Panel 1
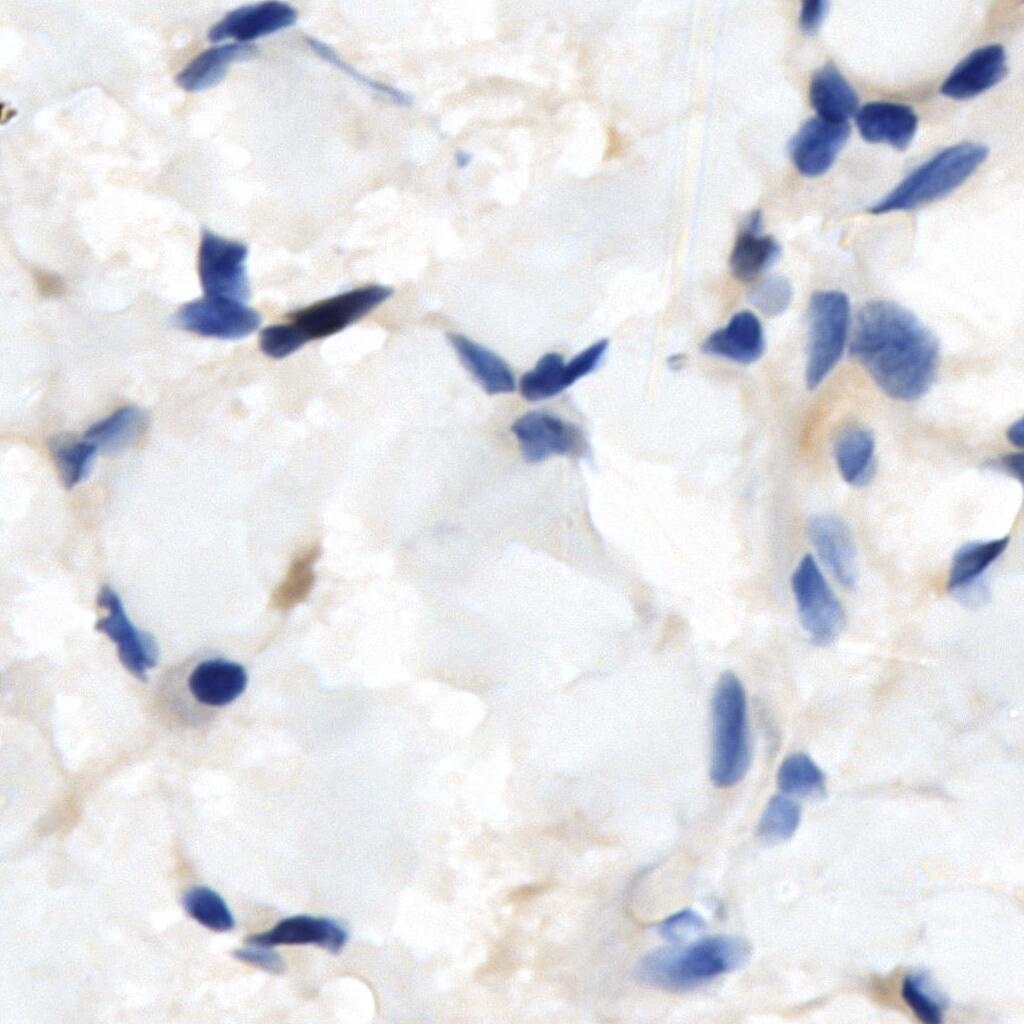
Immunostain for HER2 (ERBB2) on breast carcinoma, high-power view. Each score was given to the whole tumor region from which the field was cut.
HER2 score of the region: 0 (negative). A patient's HER2 score is read over the whole tumor, not one field.
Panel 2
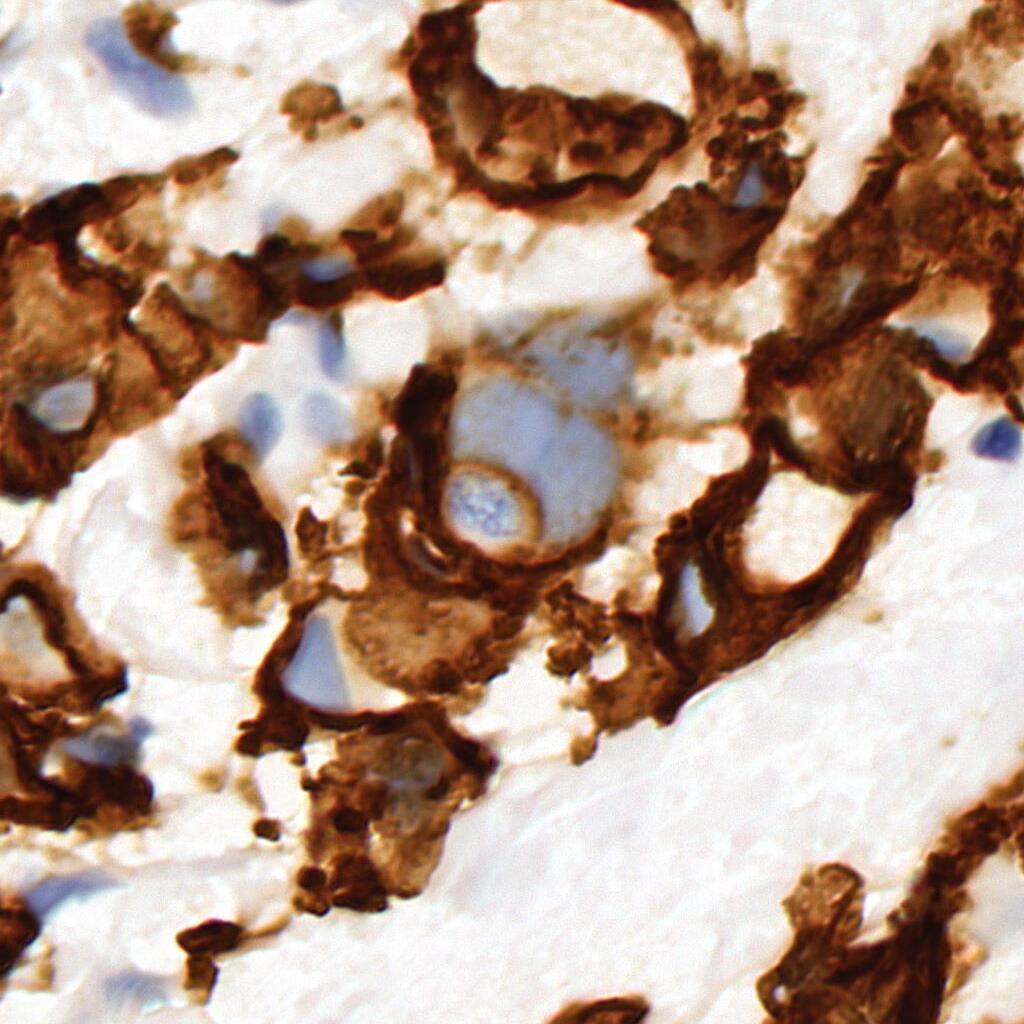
Region's HER2 IHC score: 3+, positive. This score means strong, complete circumferential membrane staining in more than 10% of tumor cells.